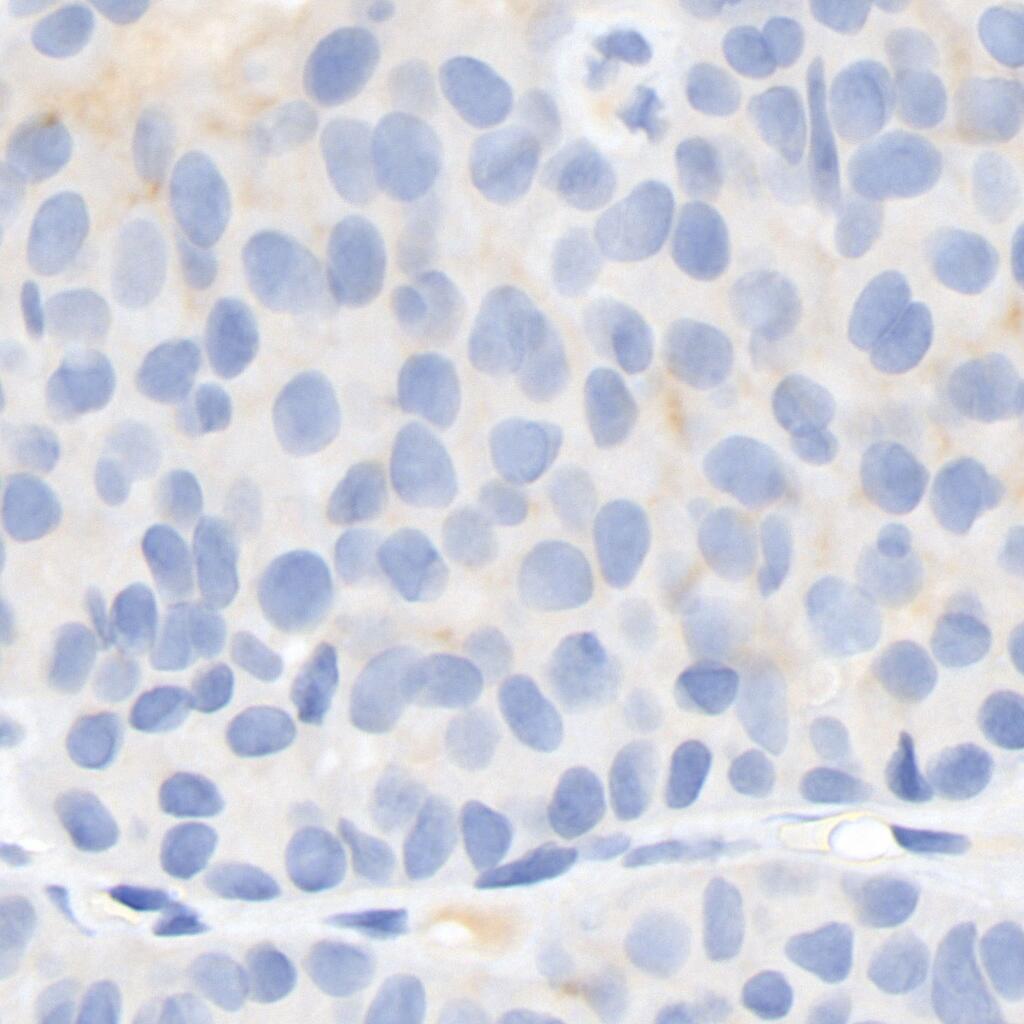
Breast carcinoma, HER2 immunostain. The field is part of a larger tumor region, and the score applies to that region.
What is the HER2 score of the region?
The region scores 0, which is negative.